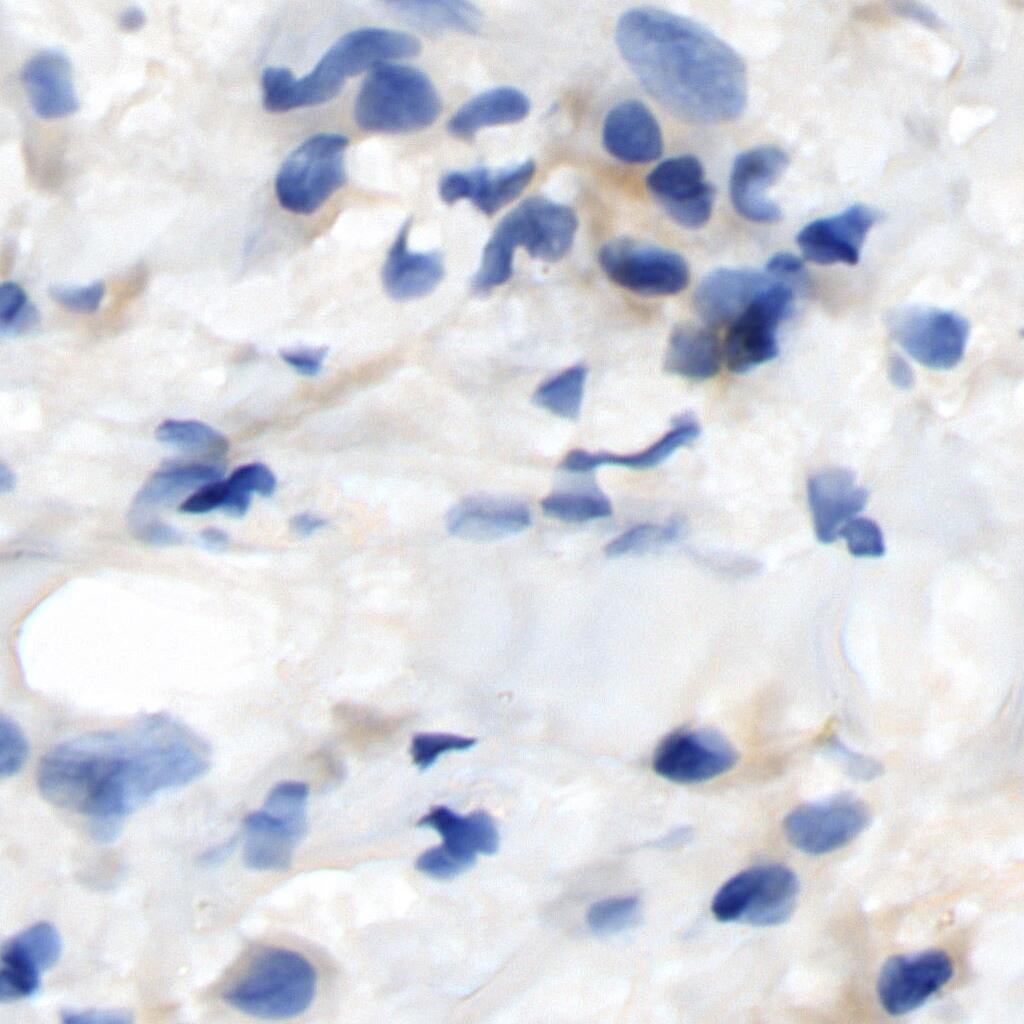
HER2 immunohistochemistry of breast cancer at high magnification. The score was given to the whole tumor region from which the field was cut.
HER2 score of the region: 0 (negative).